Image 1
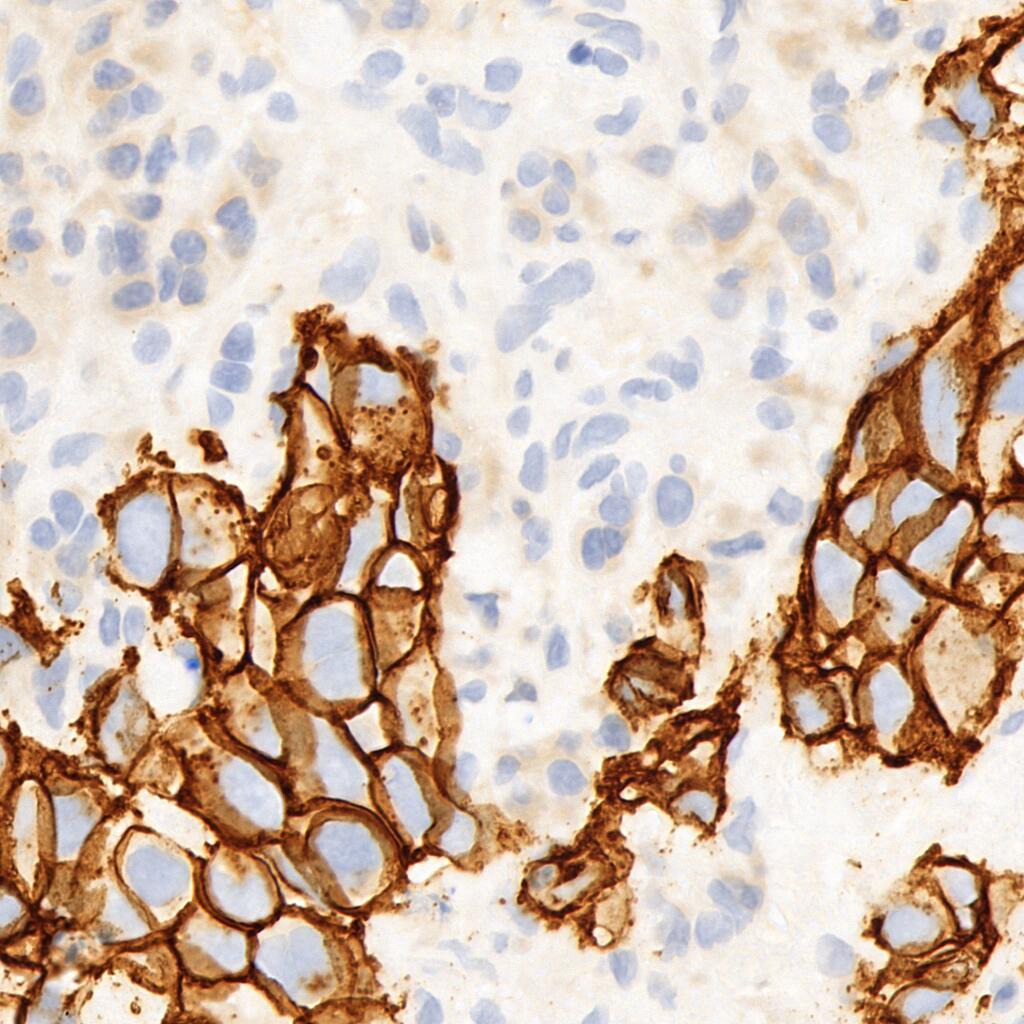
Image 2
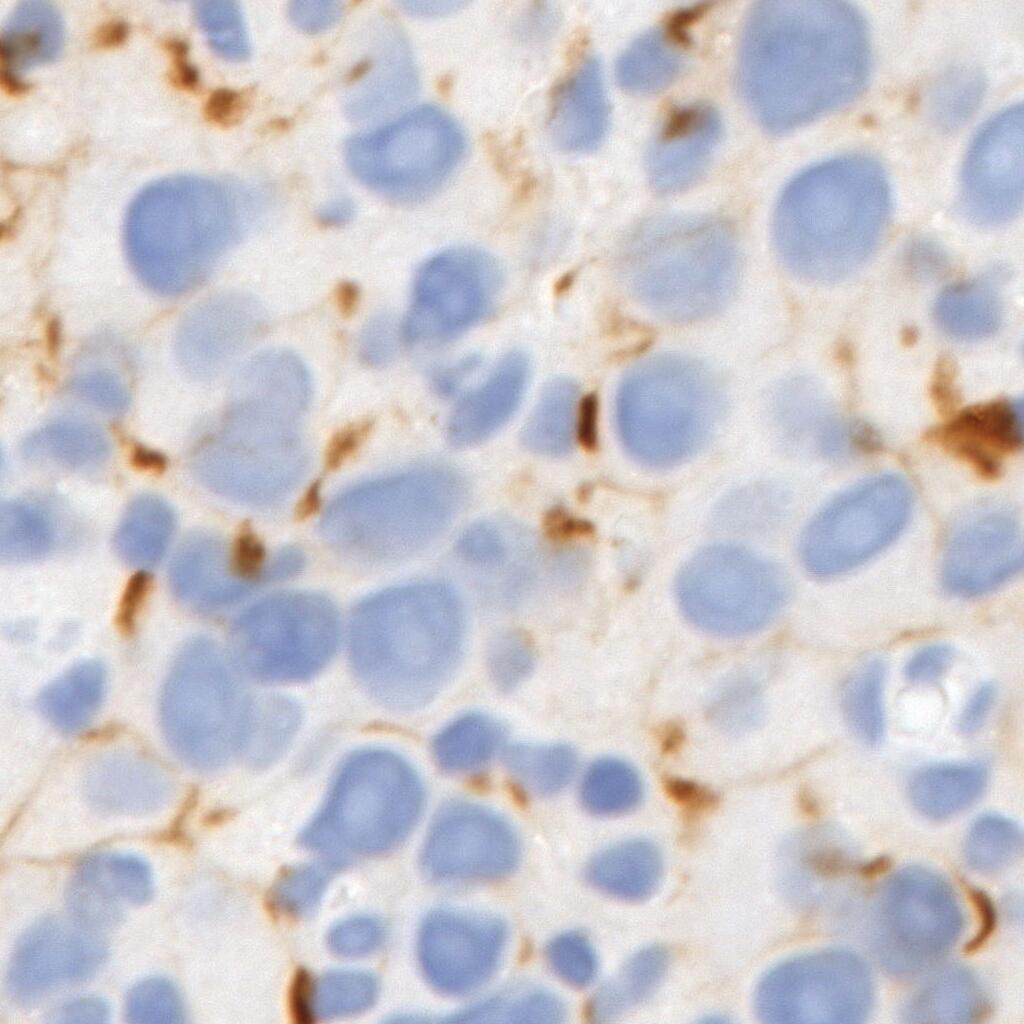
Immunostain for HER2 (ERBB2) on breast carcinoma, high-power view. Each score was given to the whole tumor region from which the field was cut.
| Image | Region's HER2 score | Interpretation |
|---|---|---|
| 1 | 3+ | positive |
| 2 | 1+ | negative |